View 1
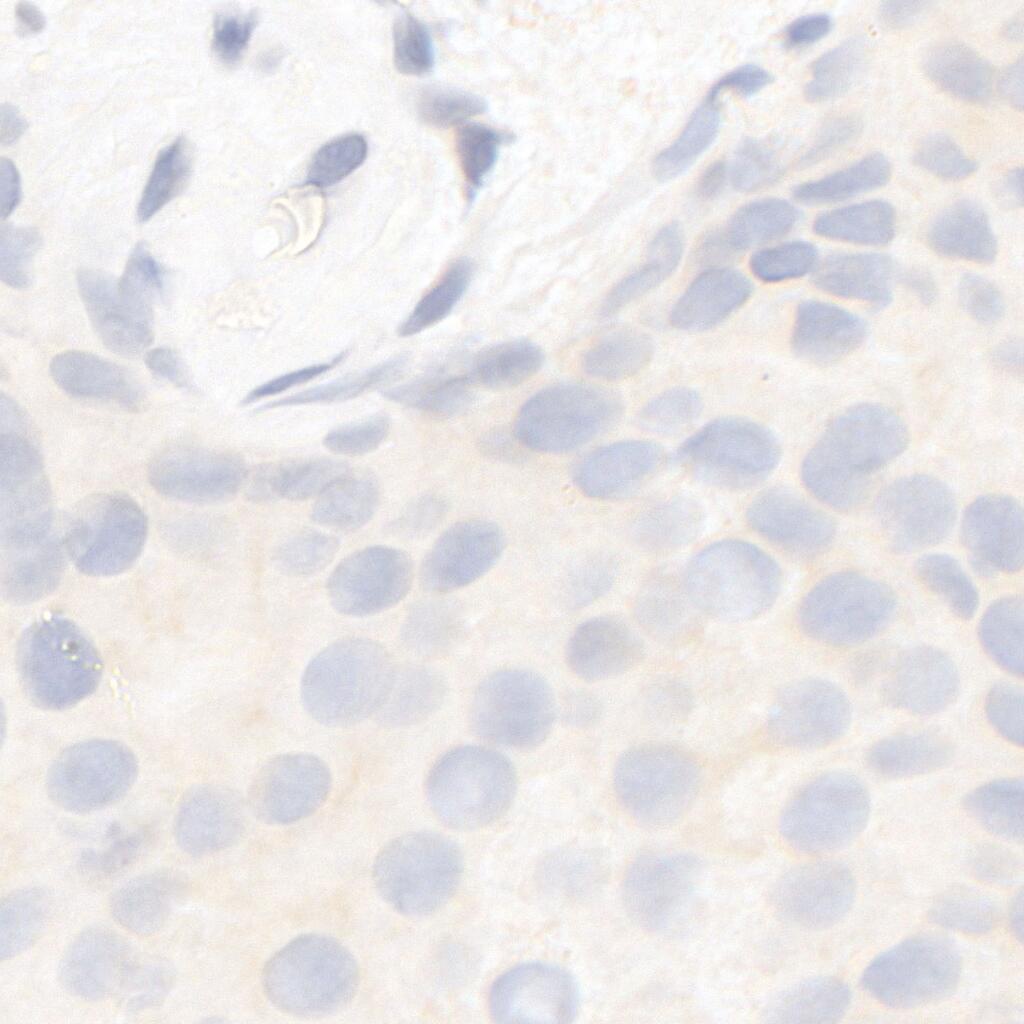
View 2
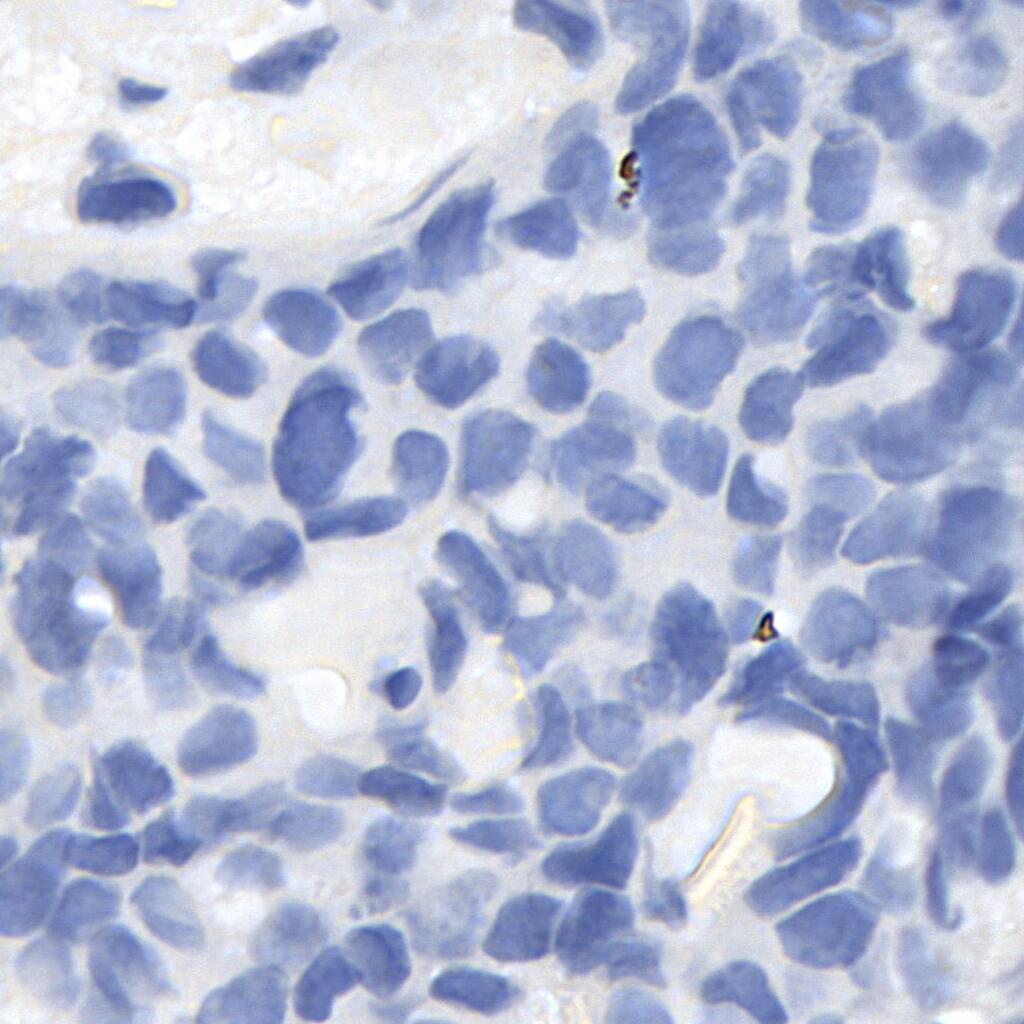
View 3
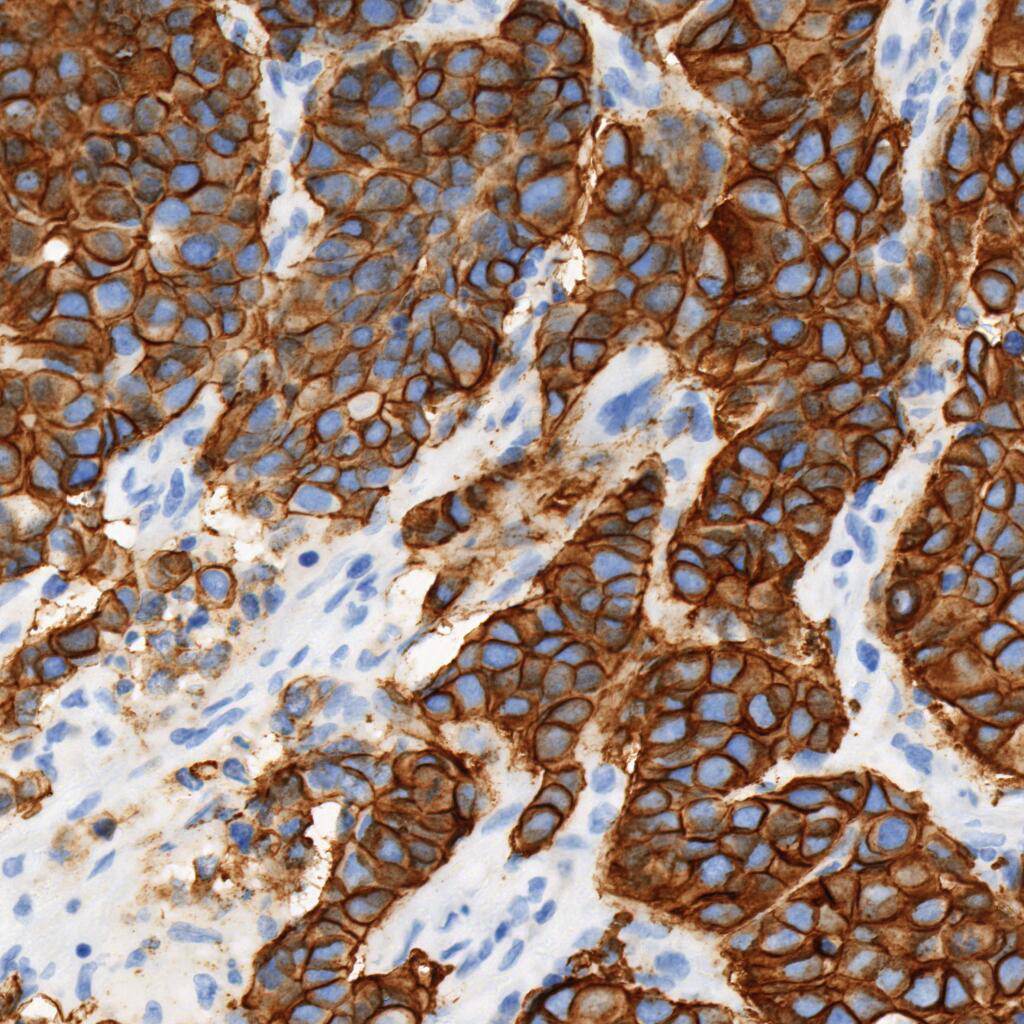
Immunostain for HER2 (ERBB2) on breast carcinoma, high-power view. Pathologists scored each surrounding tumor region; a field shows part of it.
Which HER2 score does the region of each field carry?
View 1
The region scores 0, which is negative. A patient's HER2 score is read over the whole tumor, not one field.
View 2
The region is negative for HER2 by immunohistochemistry (score 0).
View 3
IHC score of the tumor region: 3+, positive.